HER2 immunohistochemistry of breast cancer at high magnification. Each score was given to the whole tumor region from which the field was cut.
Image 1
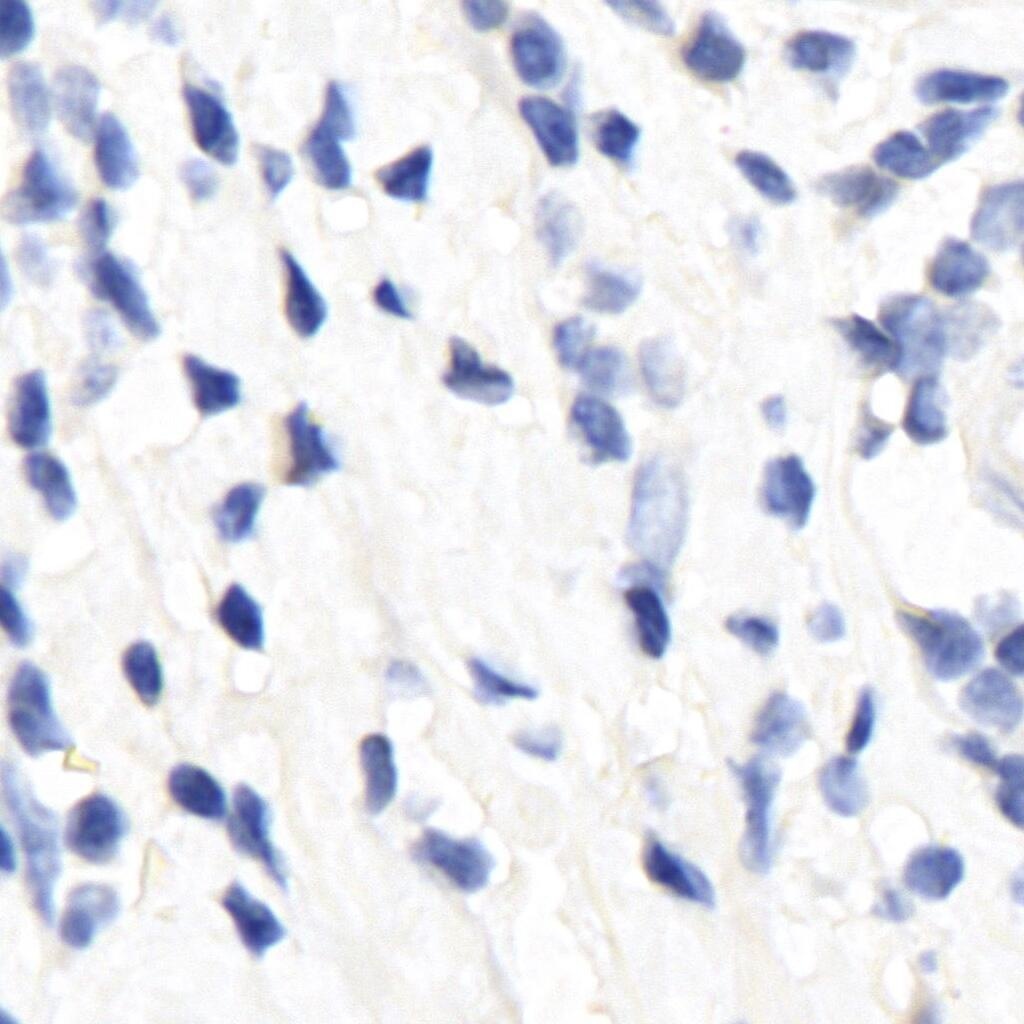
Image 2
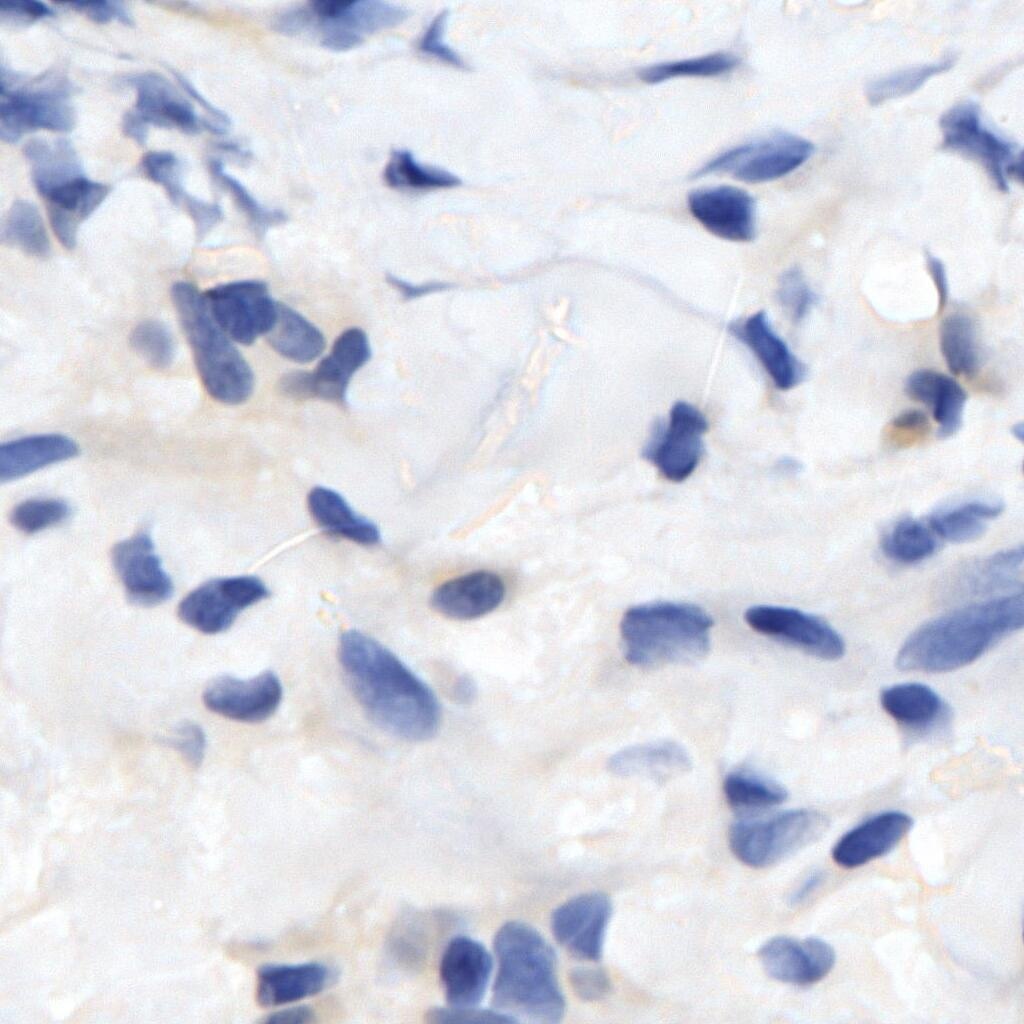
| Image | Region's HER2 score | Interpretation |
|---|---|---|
| 1 | 0 | negative |
| 2 | 0 | negative |